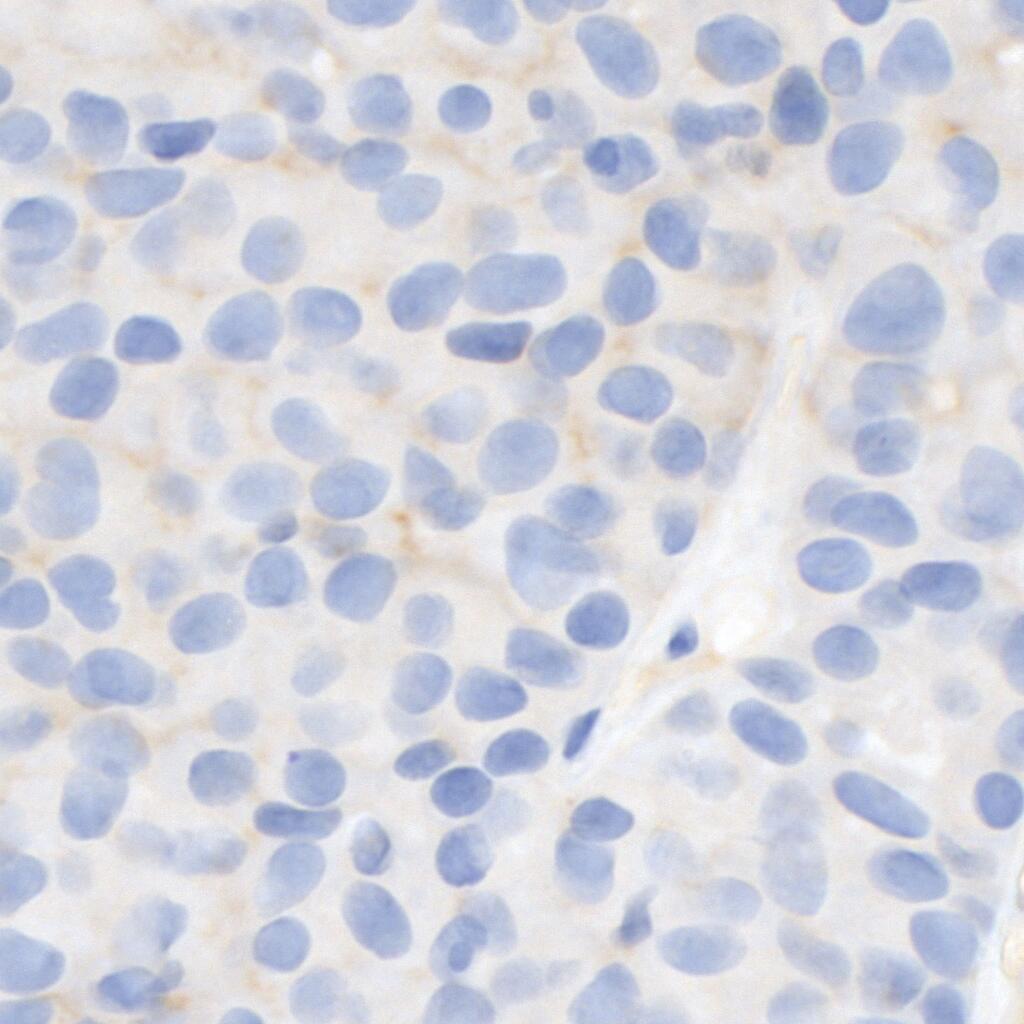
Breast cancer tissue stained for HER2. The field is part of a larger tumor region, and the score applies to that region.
HER2 score of the region: 0, negative.